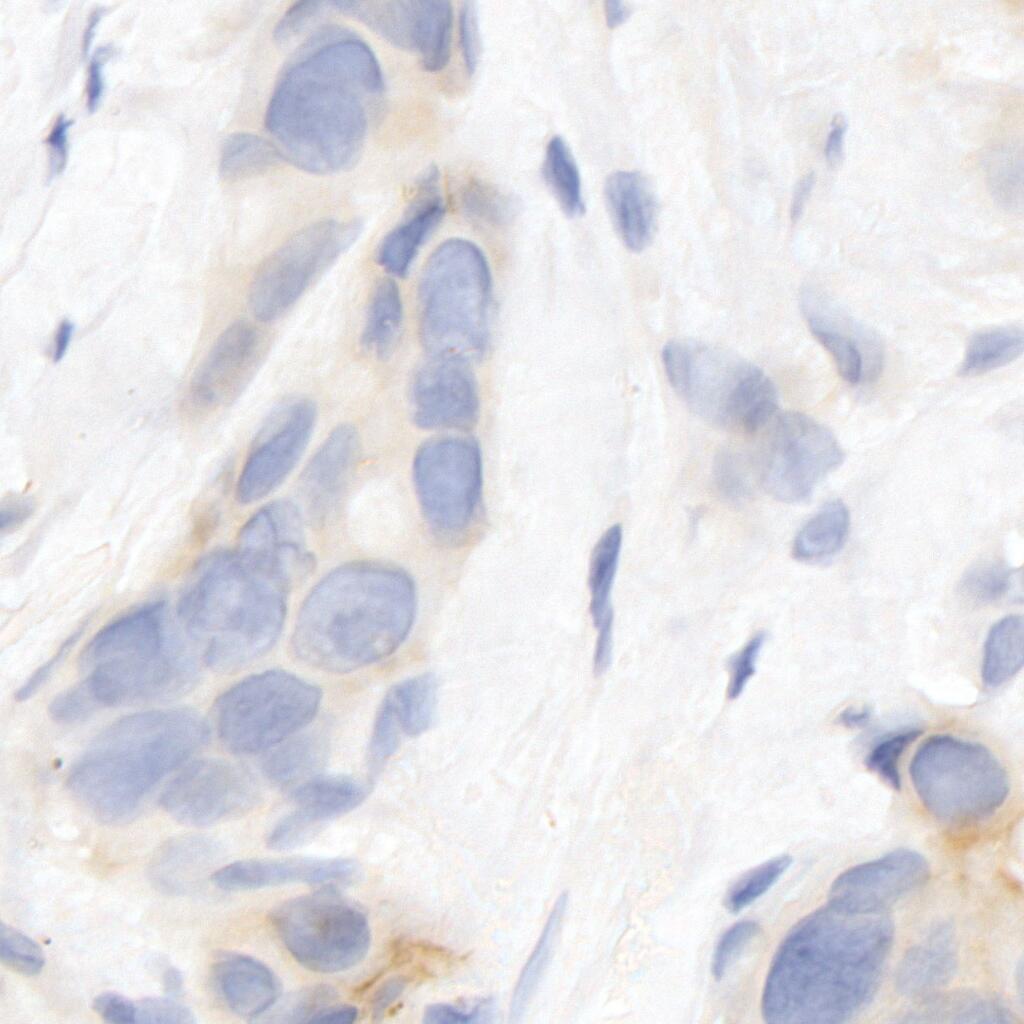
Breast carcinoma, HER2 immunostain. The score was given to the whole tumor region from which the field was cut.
HER2 score of the region: 1+
Interpretation: negative